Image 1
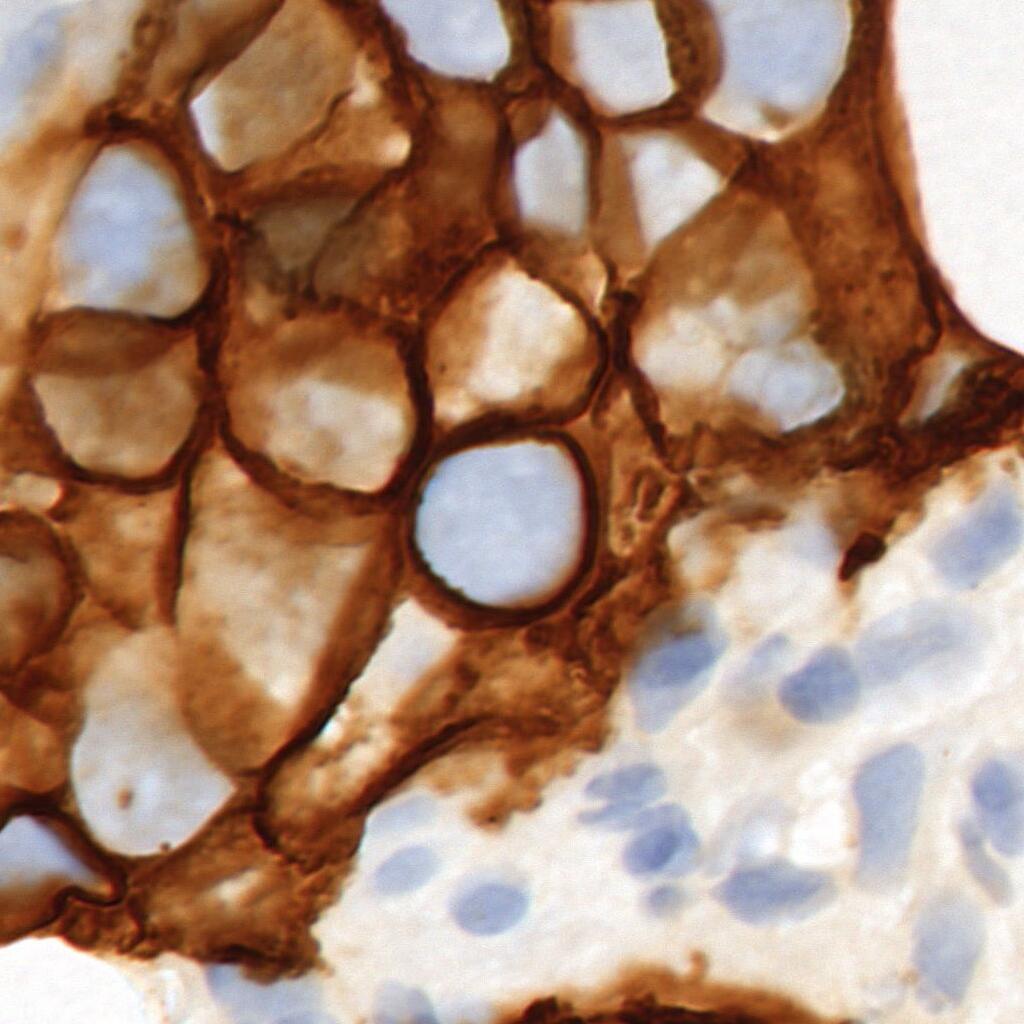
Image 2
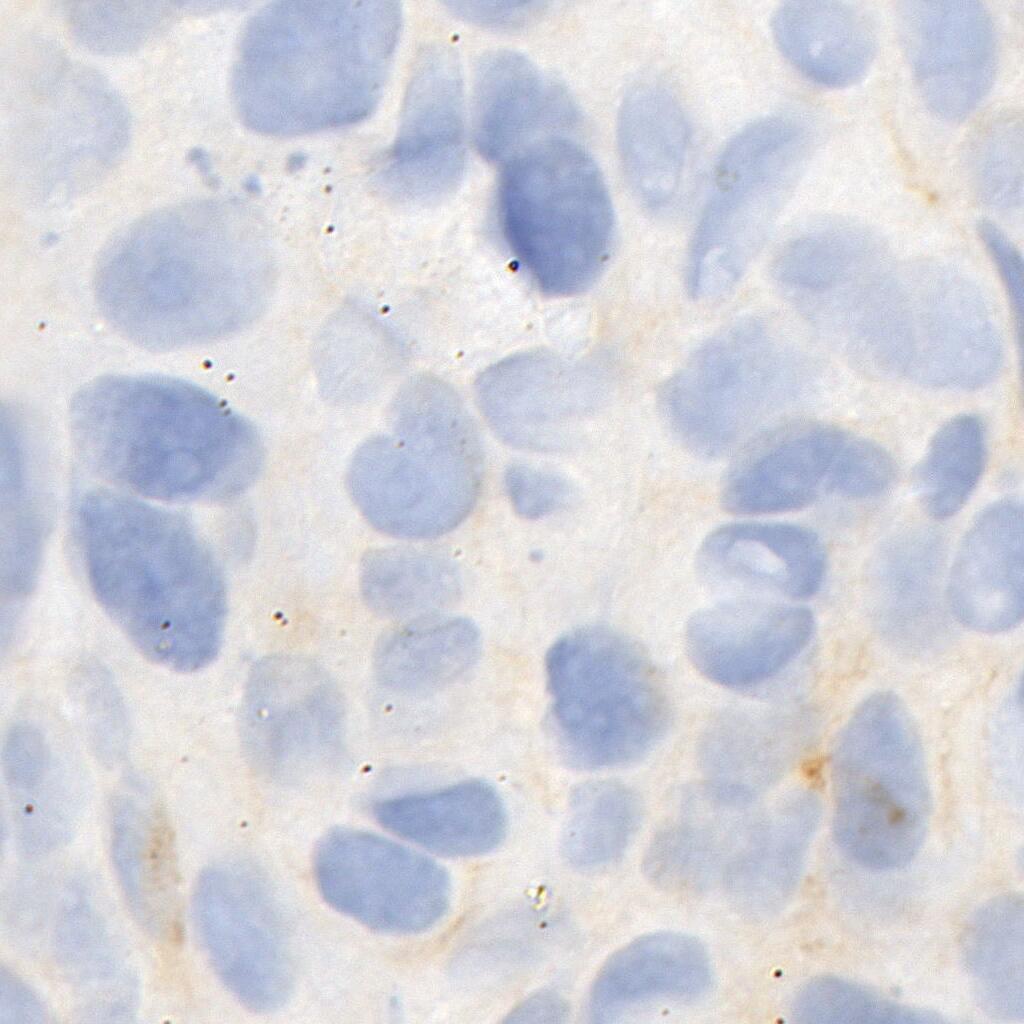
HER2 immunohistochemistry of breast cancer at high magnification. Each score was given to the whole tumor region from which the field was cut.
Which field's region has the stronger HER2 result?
The region of Image 1 (3+) scores higher than the region of Image 2 (0).
Image 1: positive.
Image 2: negative.